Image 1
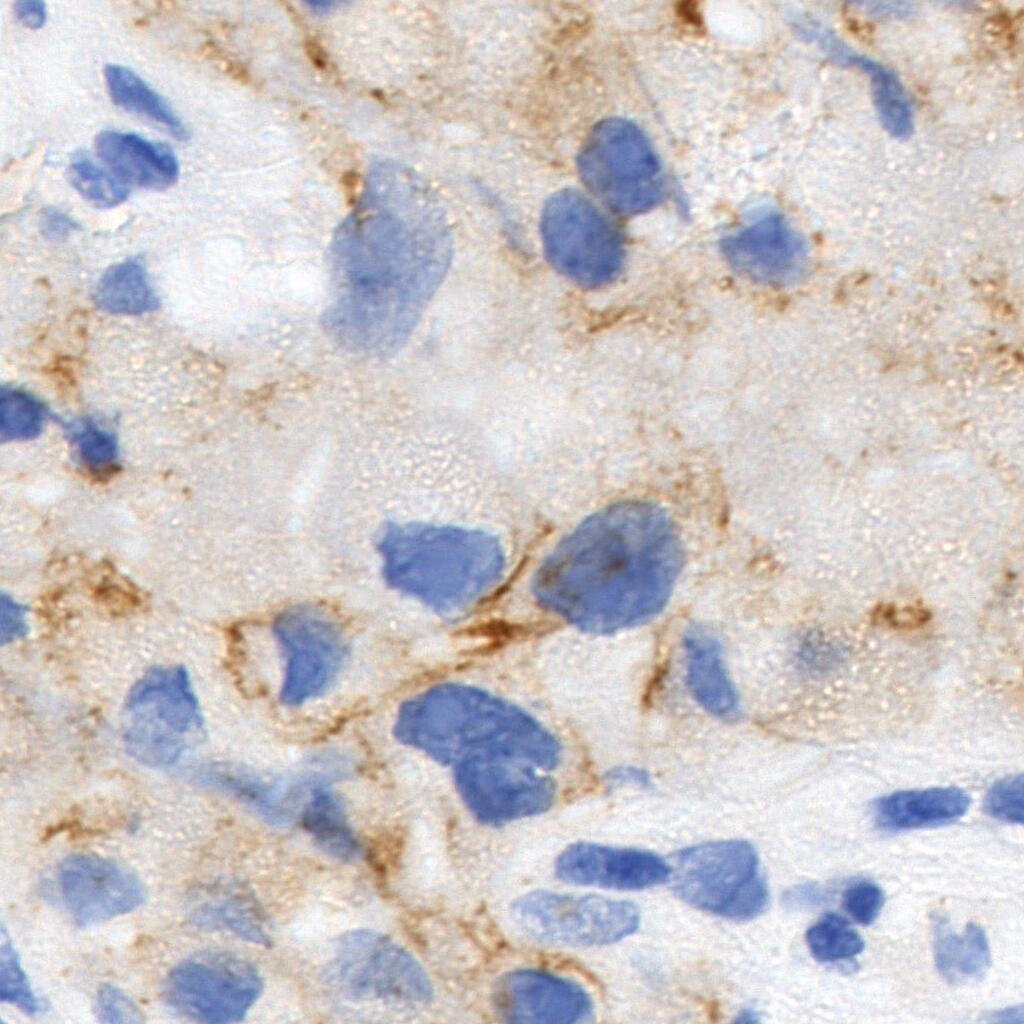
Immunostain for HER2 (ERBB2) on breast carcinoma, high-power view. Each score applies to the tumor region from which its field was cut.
The region is equivocal for HER2 by immunohistochemistry (score 2+).
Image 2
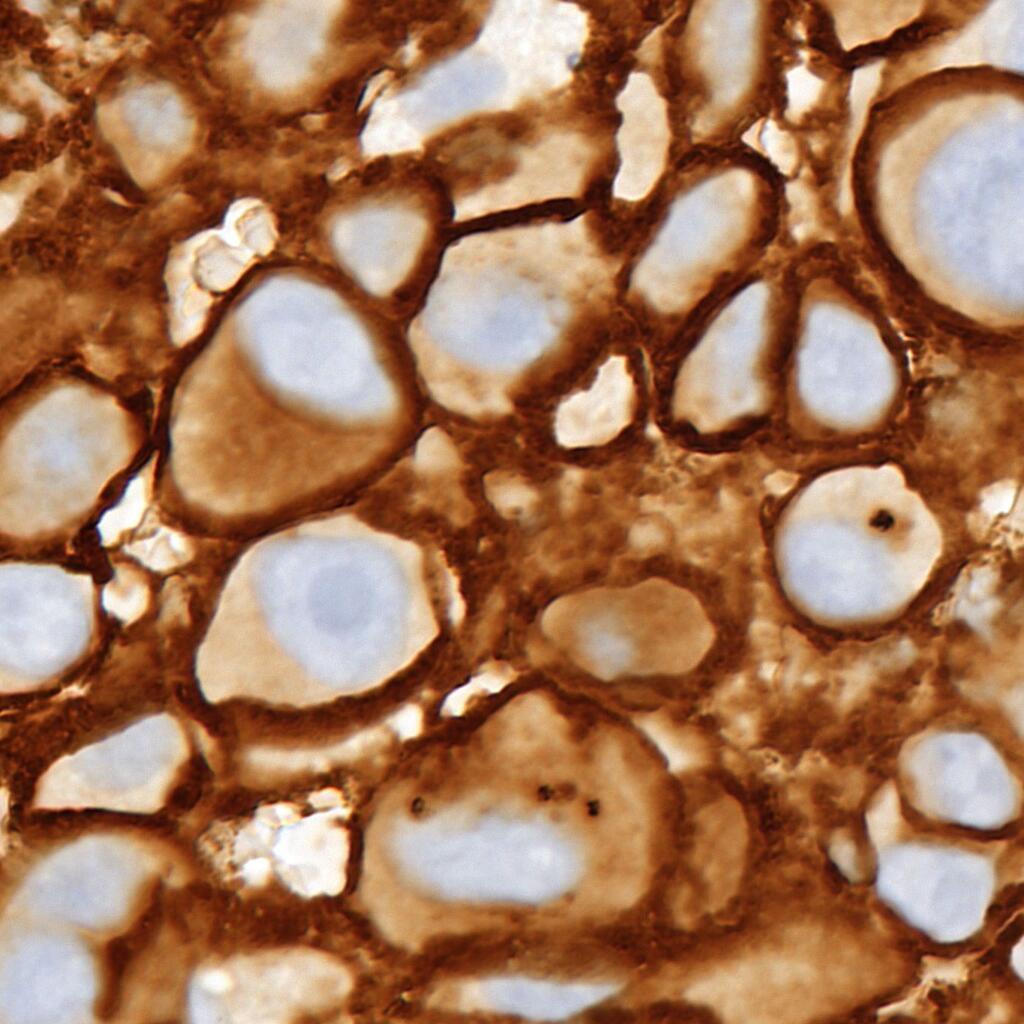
HER2 score of the region: 3+, positive. This score means intense, complete circumferential membrane staining in over 10% of tumor cells.